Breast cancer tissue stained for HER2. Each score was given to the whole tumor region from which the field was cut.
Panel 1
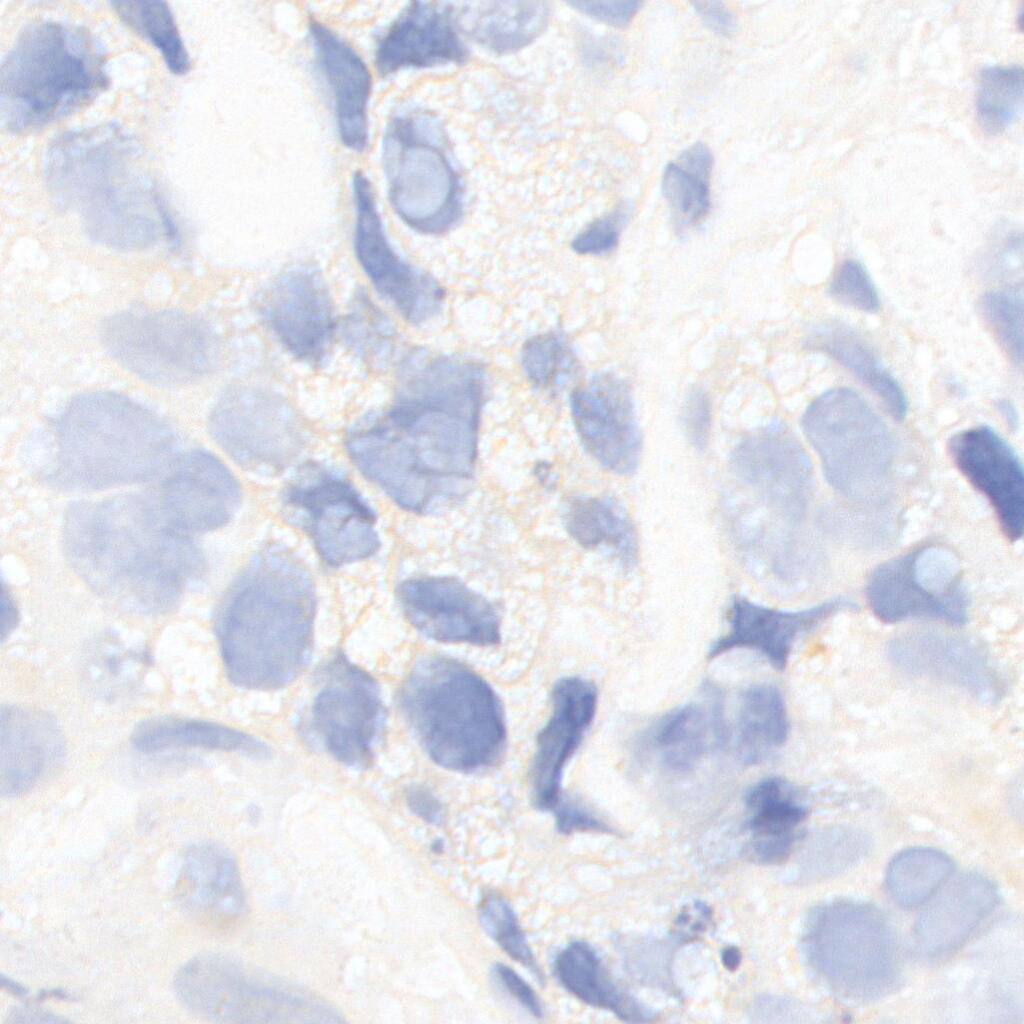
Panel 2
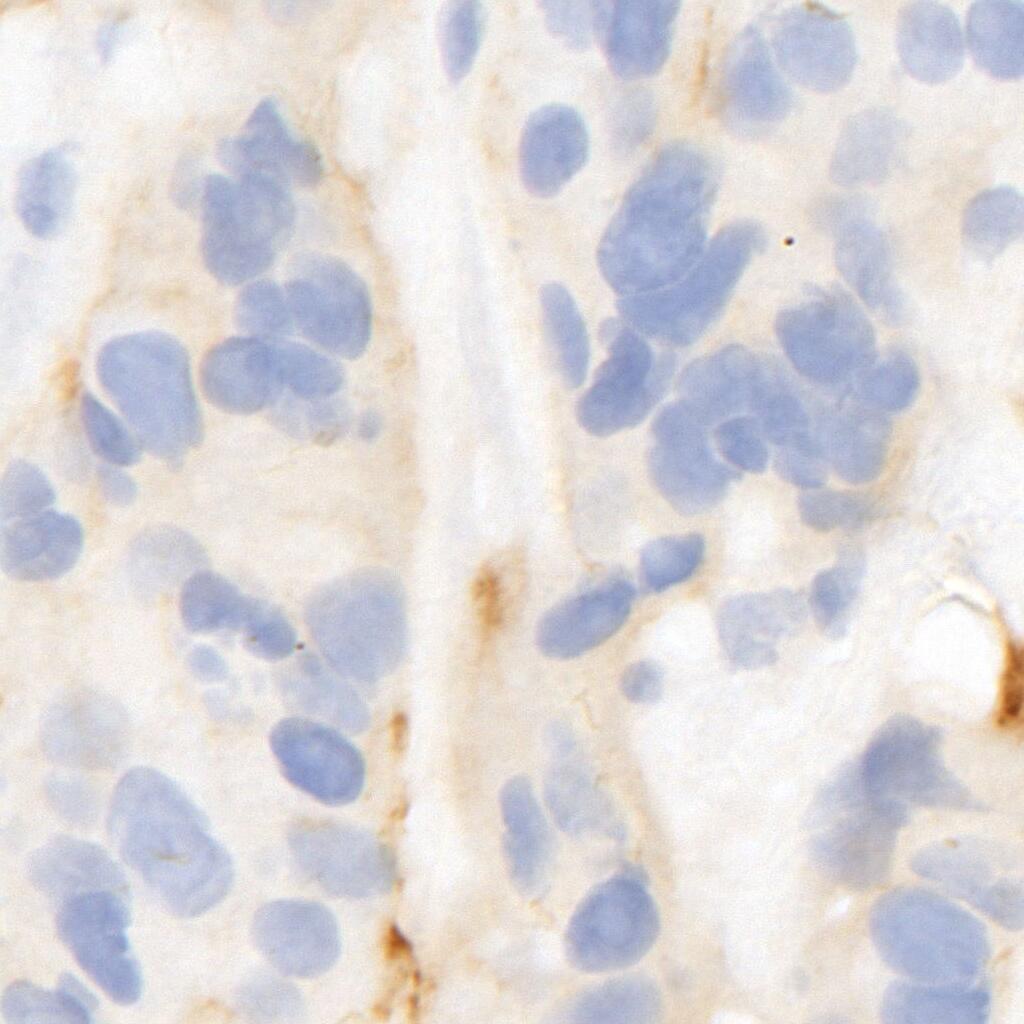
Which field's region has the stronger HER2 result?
The region of Panel 2 (1+) scores higher than the region of Panel 1 (0).
Panel 1: negative.
Panel 2: negative.